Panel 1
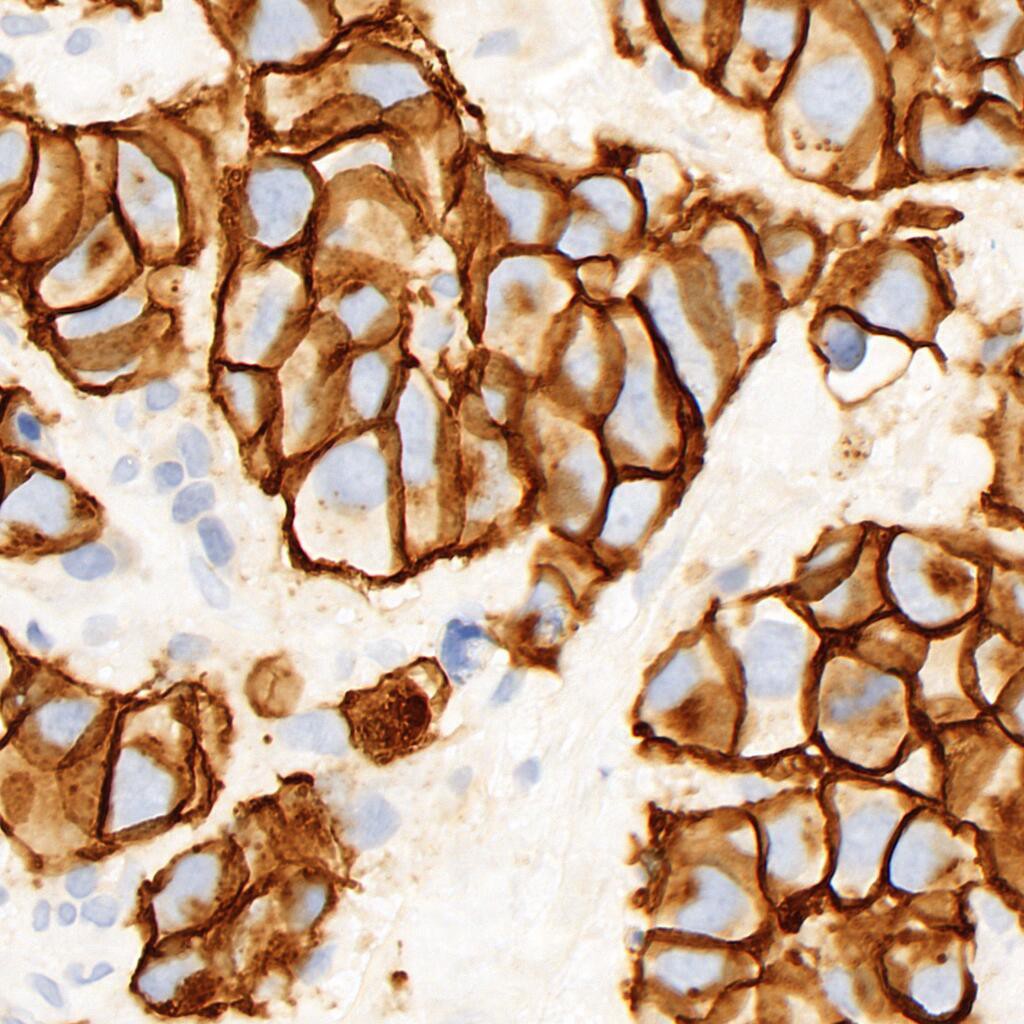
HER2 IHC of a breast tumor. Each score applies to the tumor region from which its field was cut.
Region's HER2 IHC score: 3+
Interpretation: positive
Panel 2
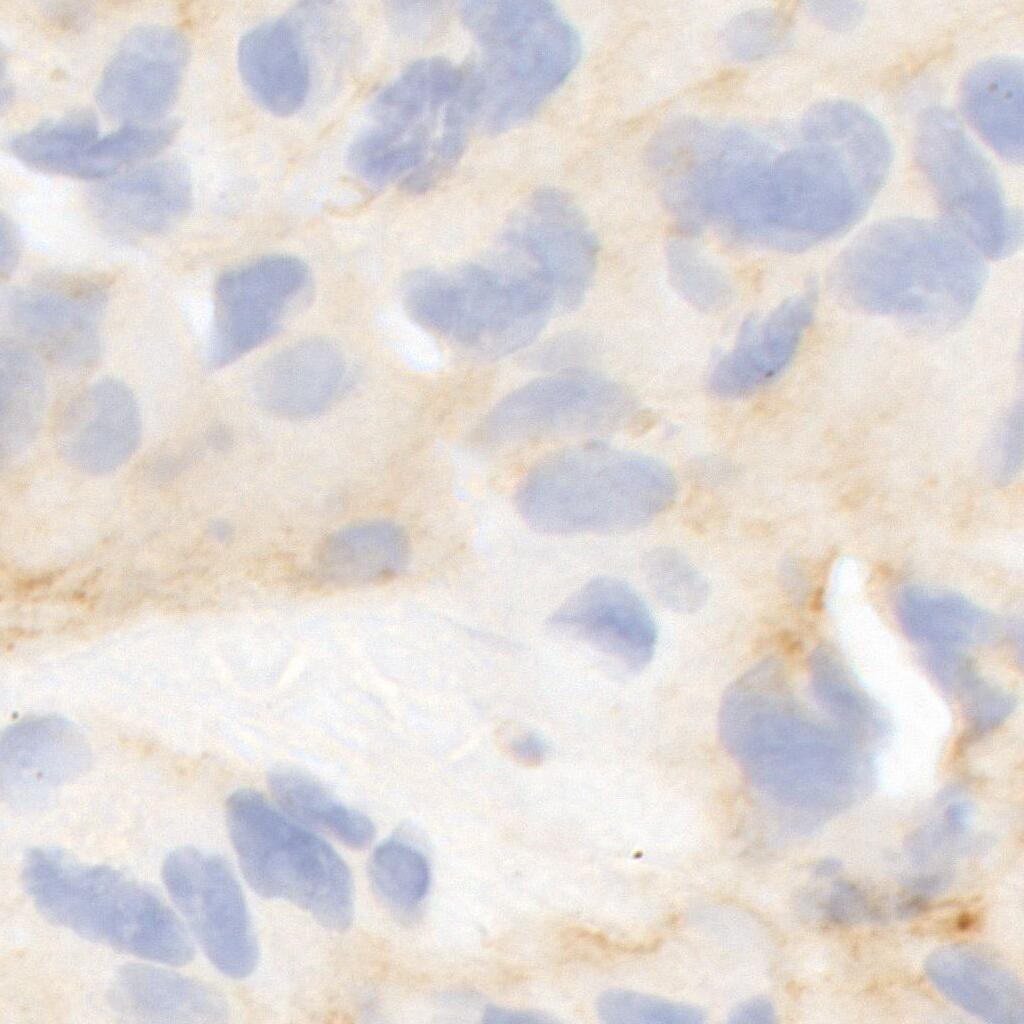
Region's HER2 IHC score: 1+
Interpretation: negative
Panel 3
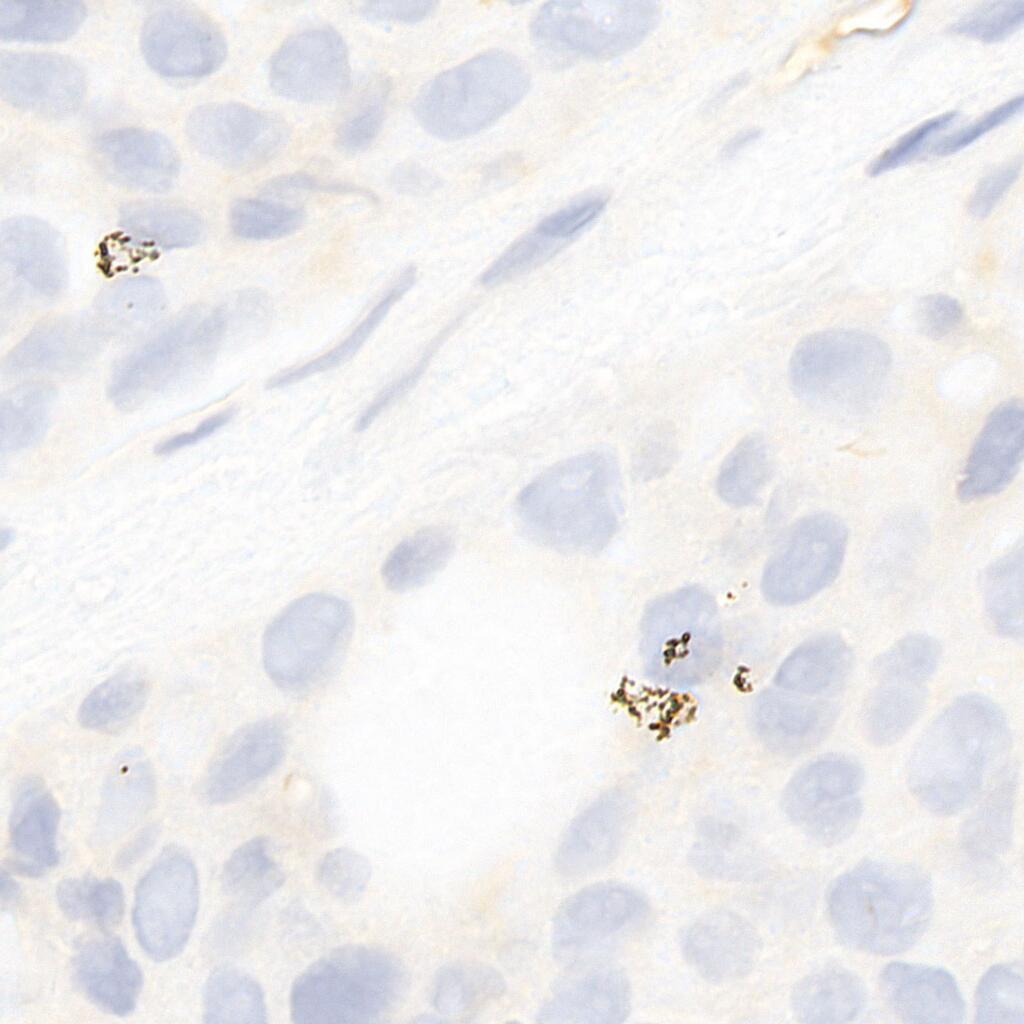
HER2 score of the region: 0
Interpretation: negative
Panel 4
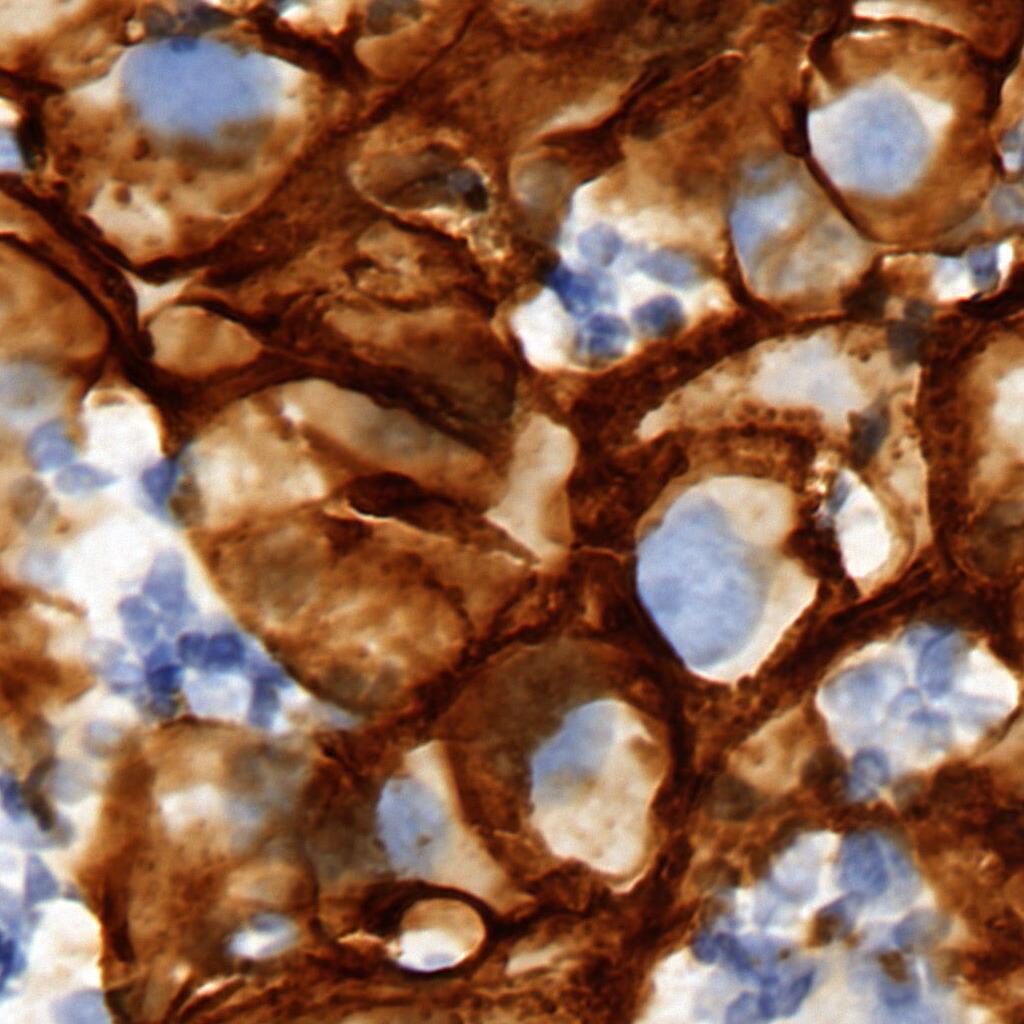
Region's HER2 IHC score: 3+
Interpretation: positive